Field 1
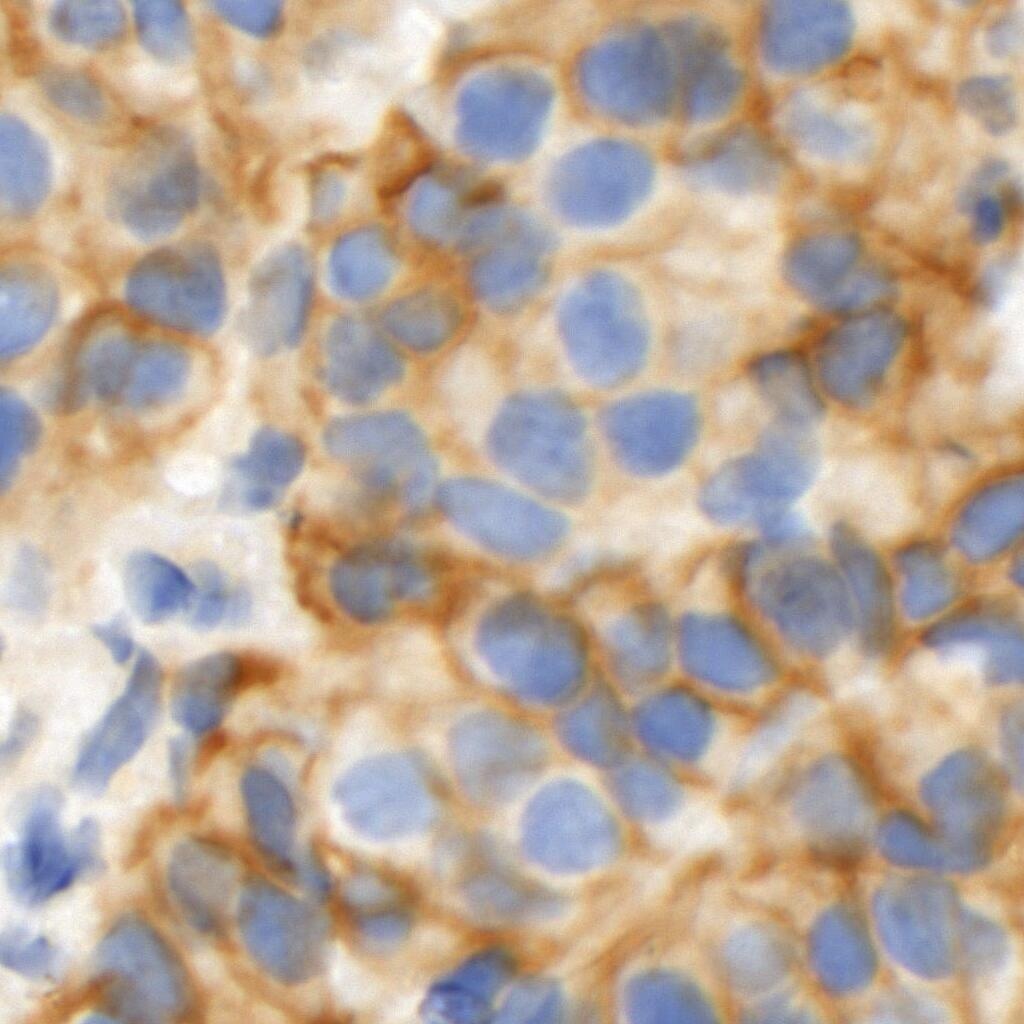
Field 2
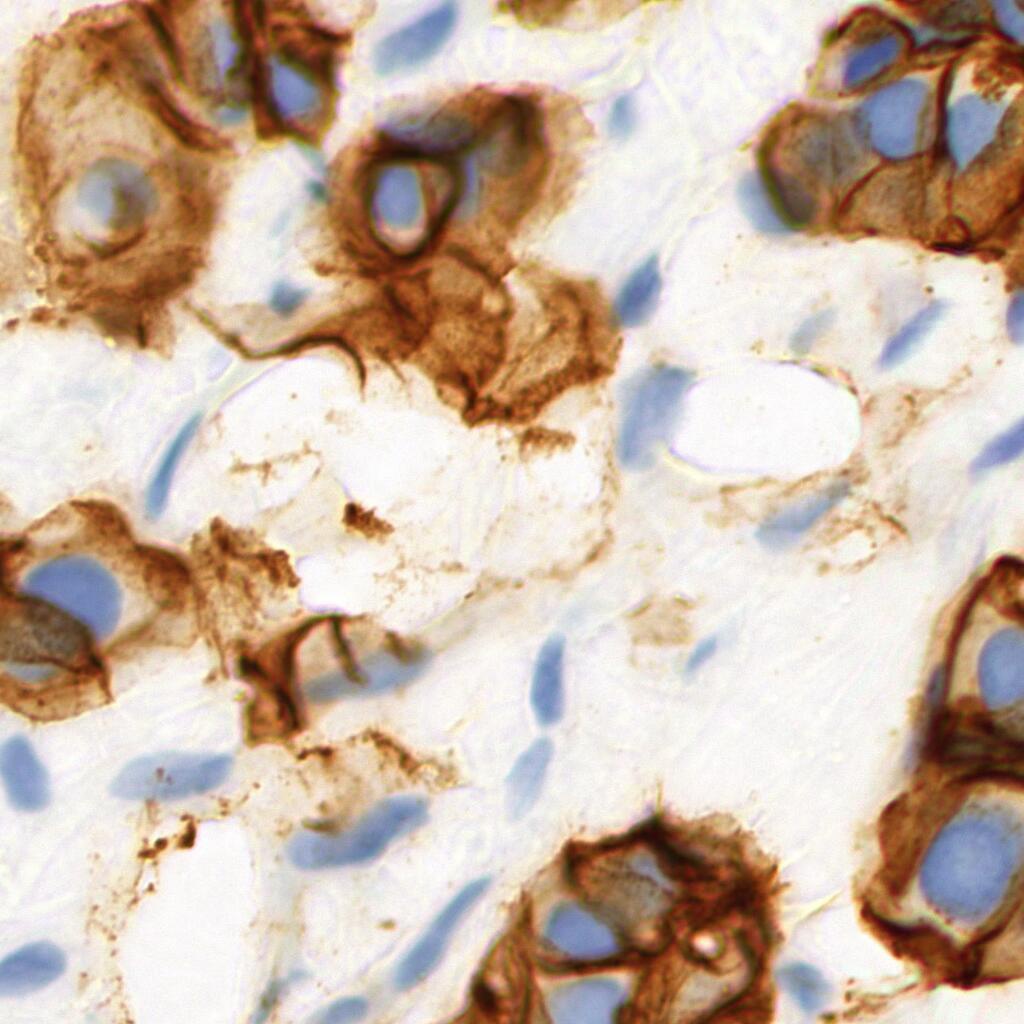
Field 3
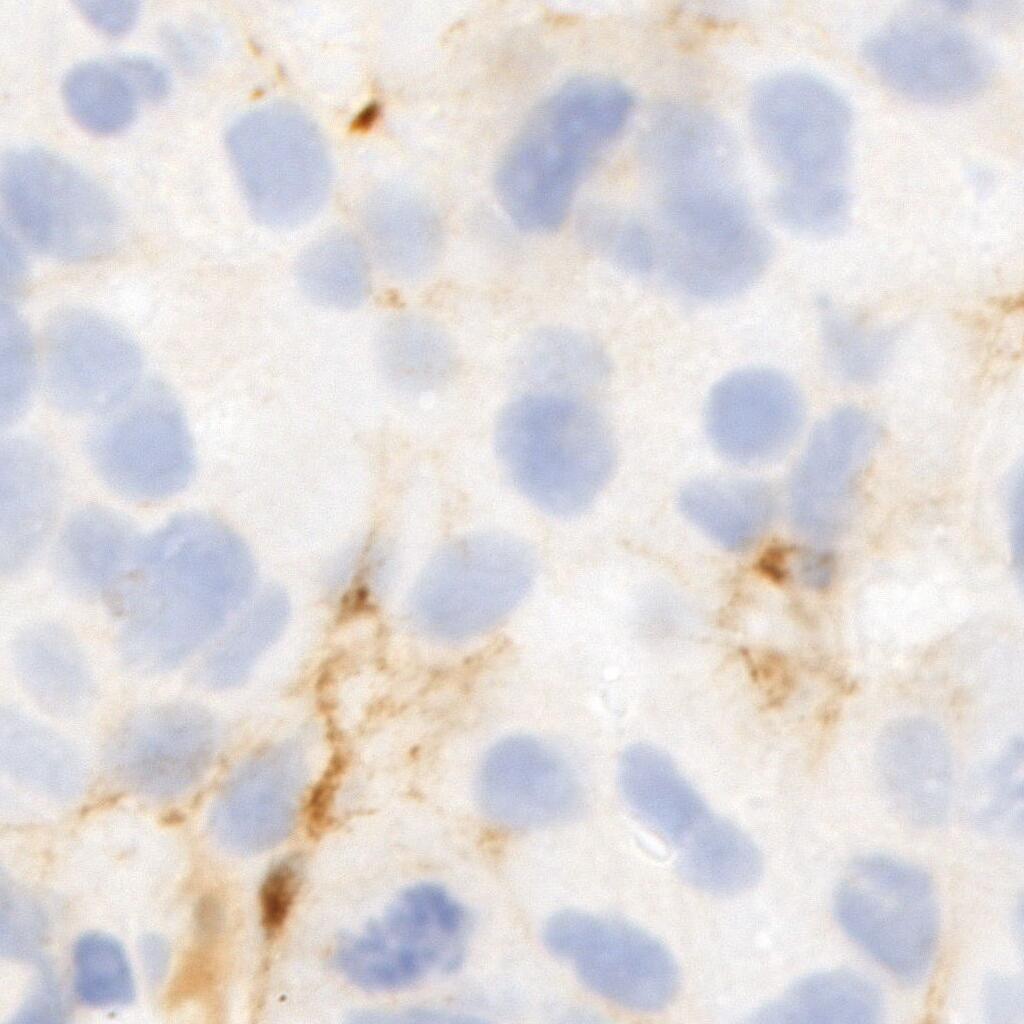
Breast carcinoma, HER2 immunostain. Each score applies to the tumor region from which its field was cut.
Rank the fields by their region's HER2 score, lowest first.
Field 3 (1+), Field 1 (2+), Field 2 (3+).
Field 1: equivocal.
Field 2: positive.
Field 3: negative.